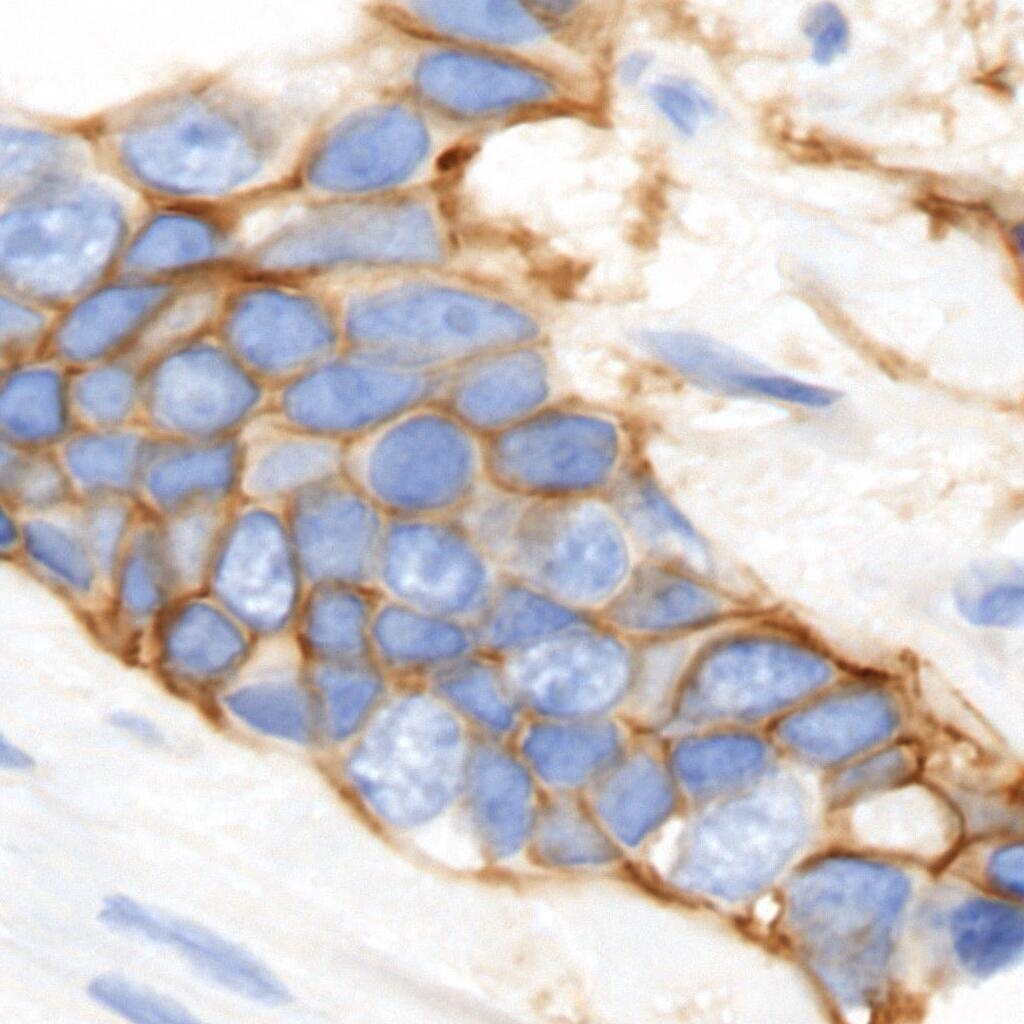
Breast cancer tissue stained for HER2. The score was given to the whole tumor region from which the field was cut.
{"region_her2_score": "2+", "interpretation": "equivocal"}